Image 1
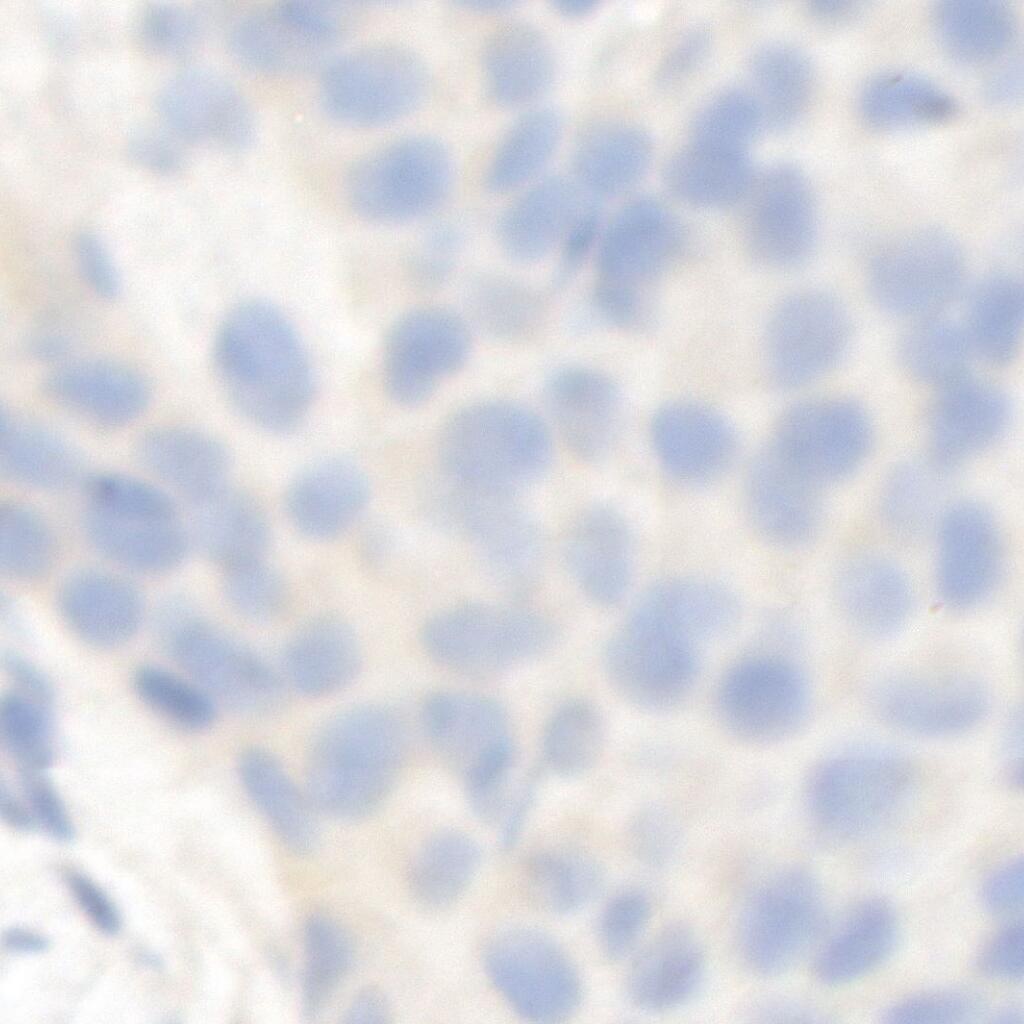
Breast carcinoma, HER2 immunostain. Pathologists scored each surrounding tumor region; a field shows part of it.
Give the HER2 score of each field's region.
The region is negative for HER2 by immunohistochemistry (score 0).
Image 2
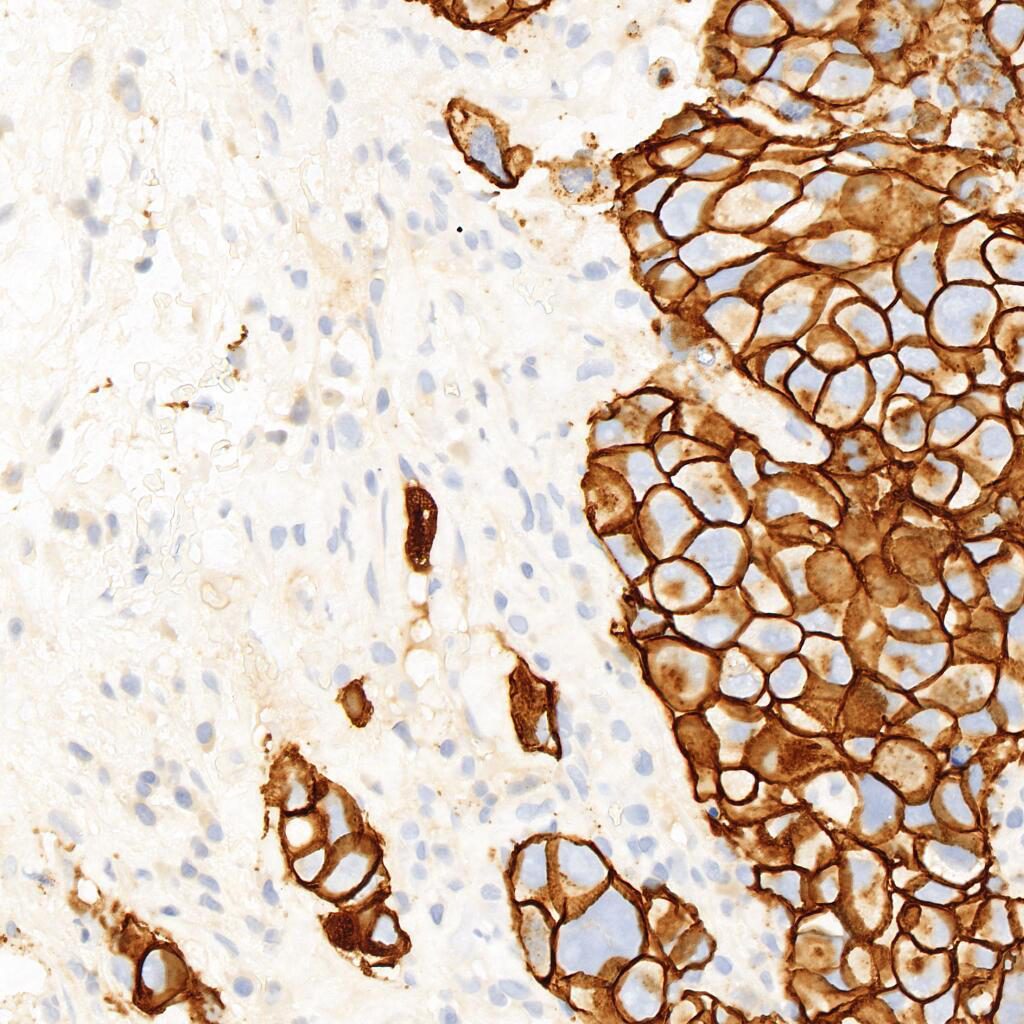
The region scores 3+, a score defined as strong, complete circumferential membrane staining in more than 10% of tumor cells. The result is positive.